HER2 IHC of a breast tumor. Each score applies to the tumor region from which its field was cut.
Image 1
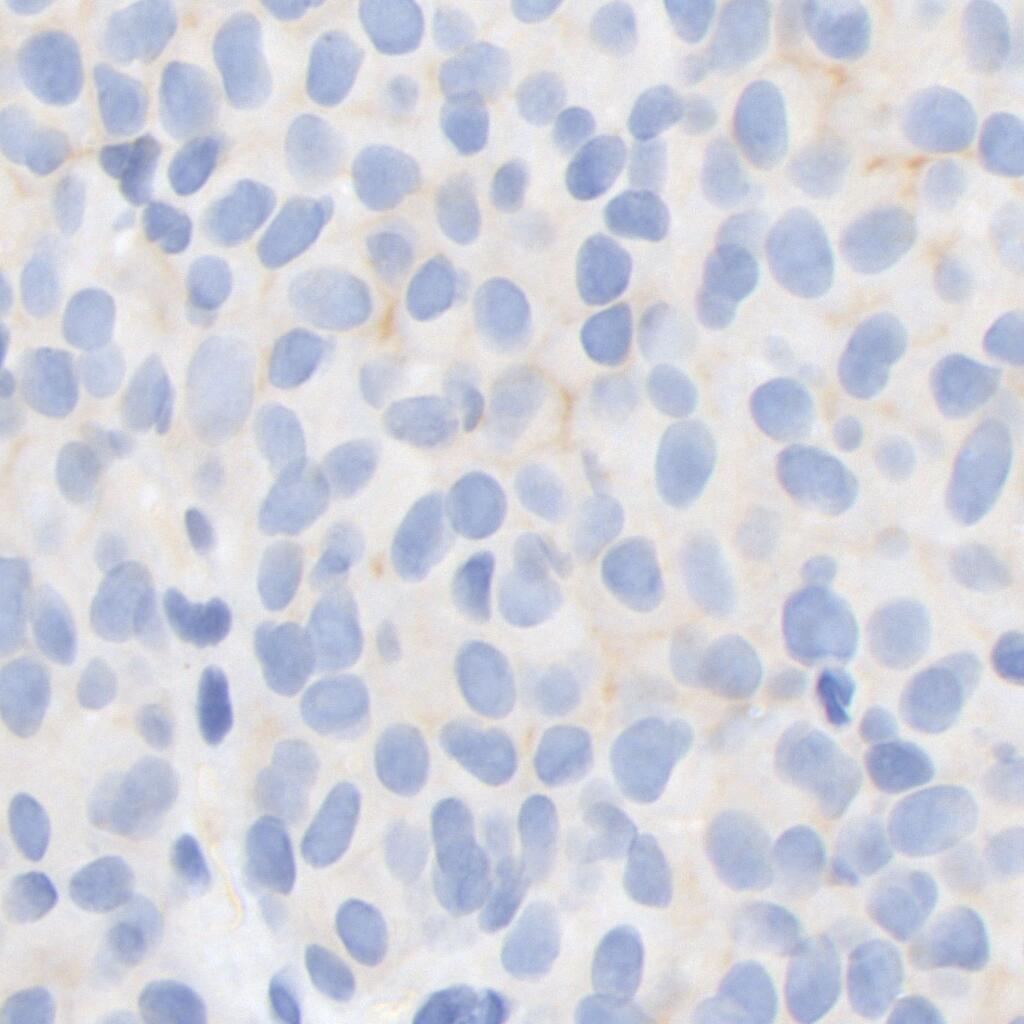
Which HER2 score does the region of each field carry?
HER2 score of the region: 0, negative.
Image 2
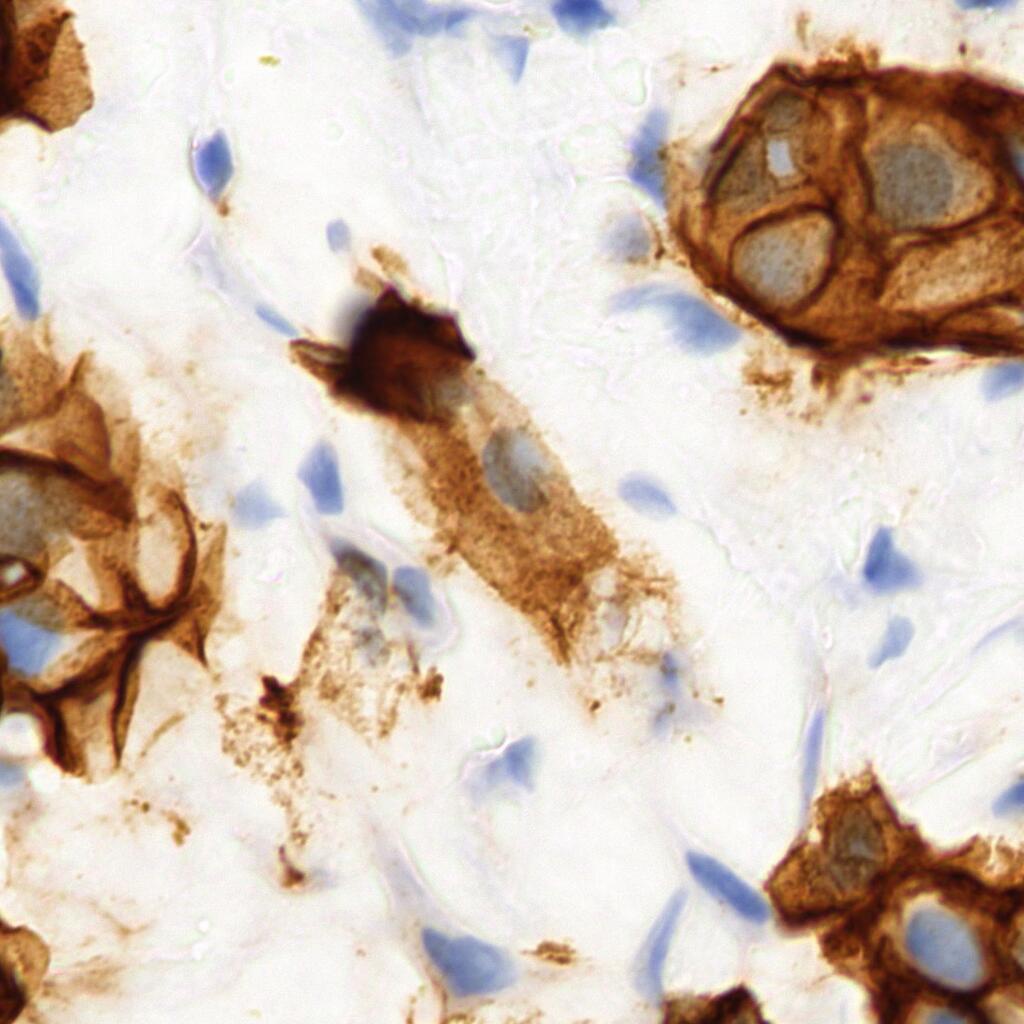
IHC score of the tumor region: 3+, positive.
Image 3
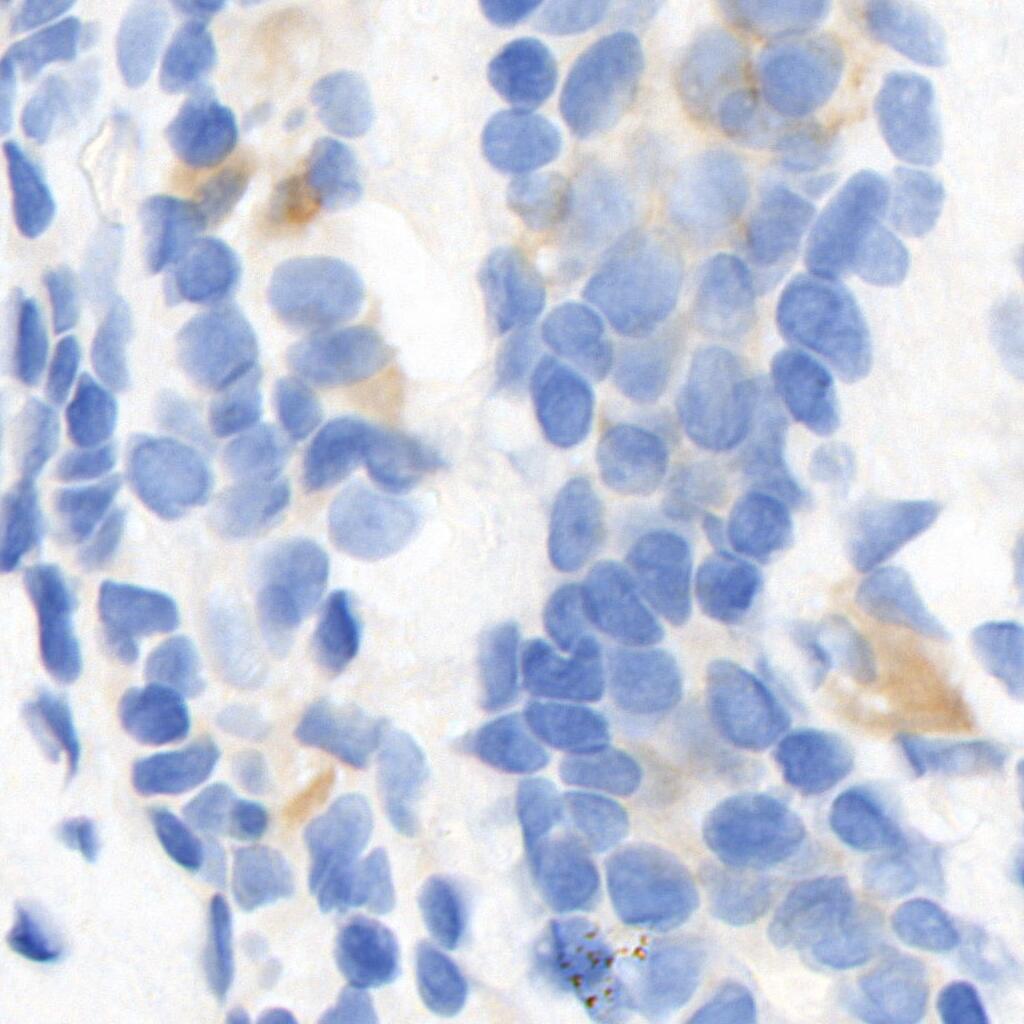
The region is negative for HER2 by immunohistochemistry (score 0).
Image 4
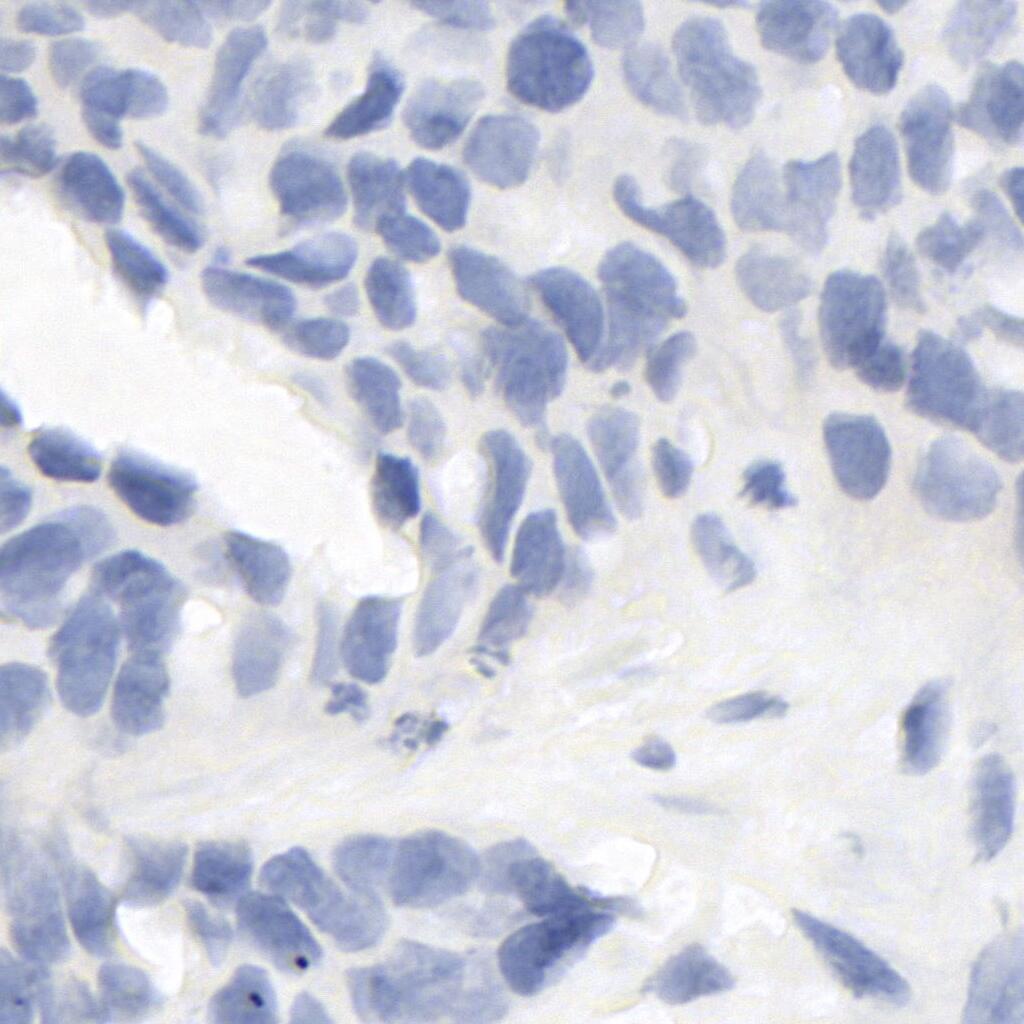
HER2 score of the region: 0, negative.